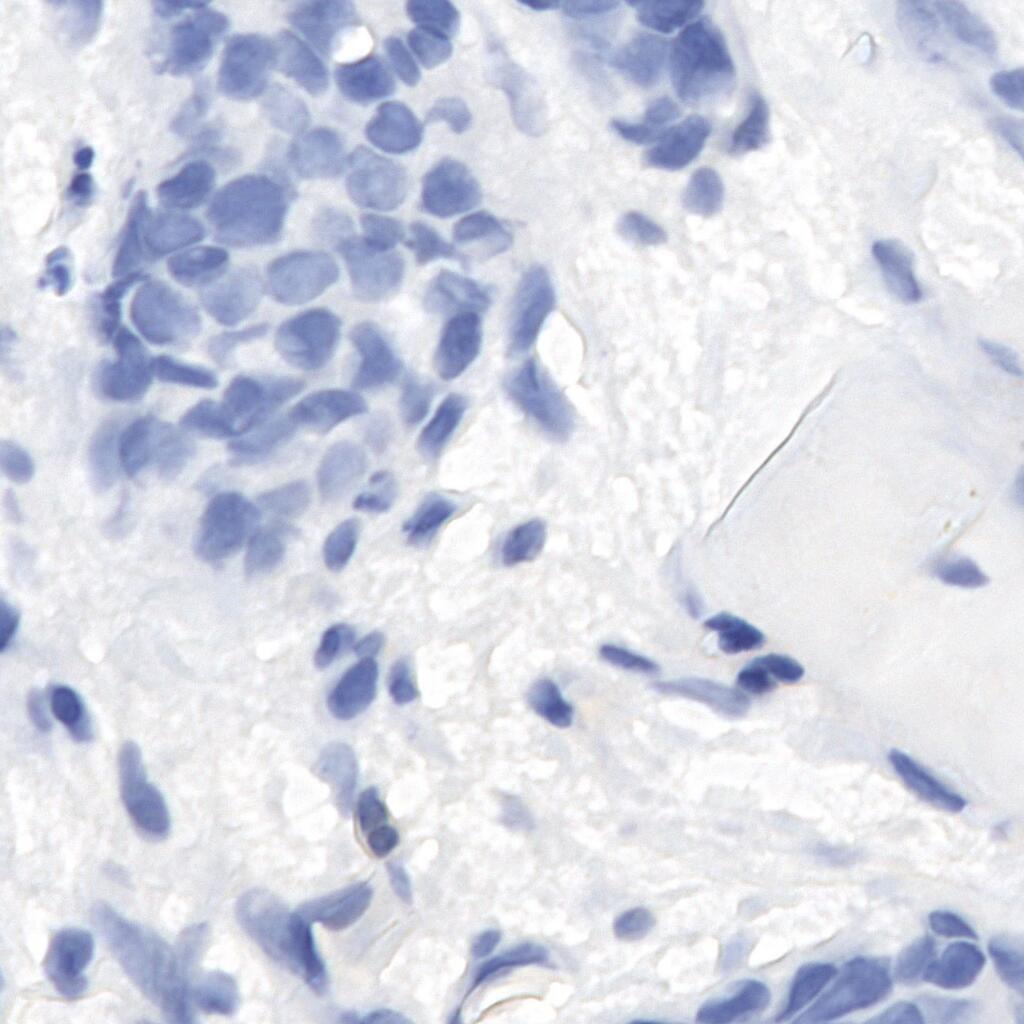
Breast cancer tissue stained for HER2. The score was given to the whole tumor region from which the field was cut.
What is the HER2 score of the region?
HER2 score of the region: 0 (negative).